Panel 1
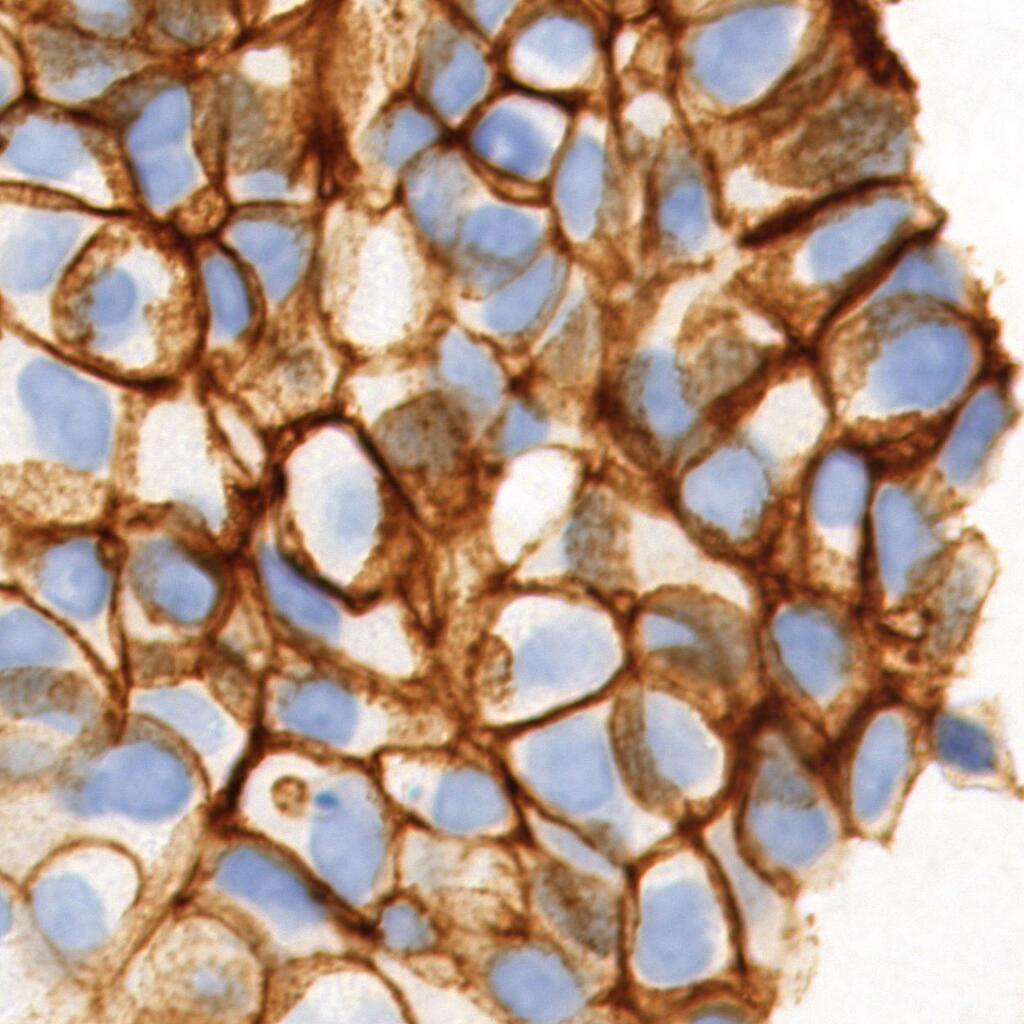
Breast carcinoma, HER2 immunostain.
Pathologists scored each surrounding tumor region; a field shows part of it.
{"region_her2_ihc_score": "3+", "interpretation": "positive"}
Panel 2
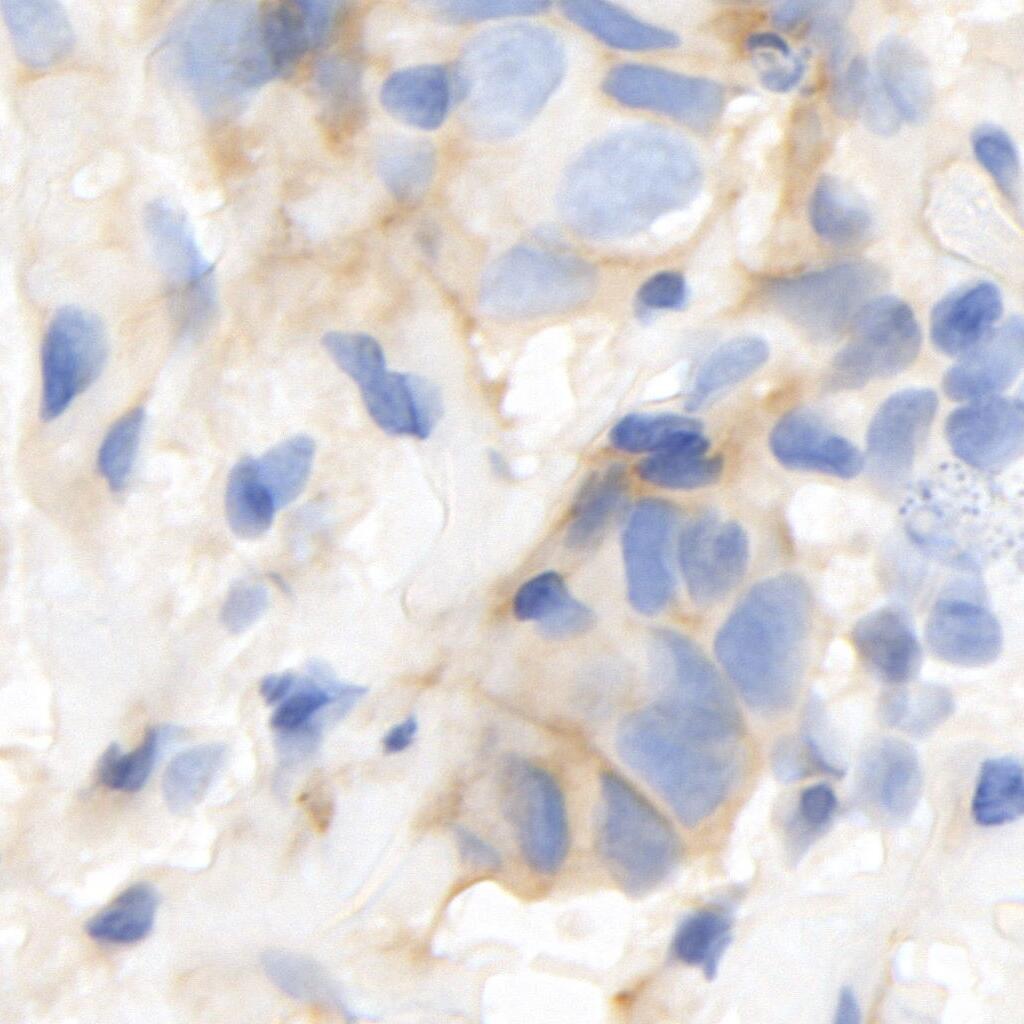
{"region_her2_score": "1+", "interpretation": "negative"}